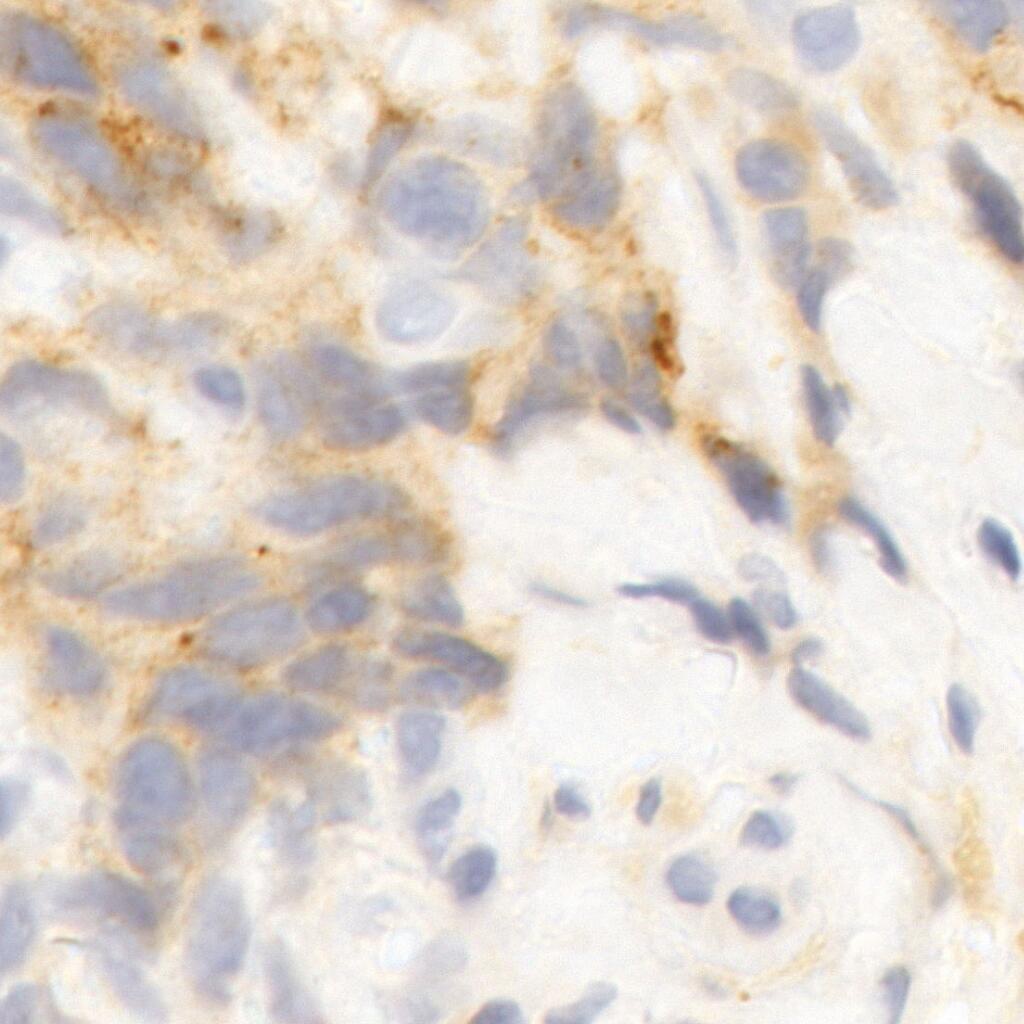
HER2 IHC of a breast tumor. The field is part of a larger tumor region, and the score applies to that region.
IHC score of the tumor region: 1+, negative.